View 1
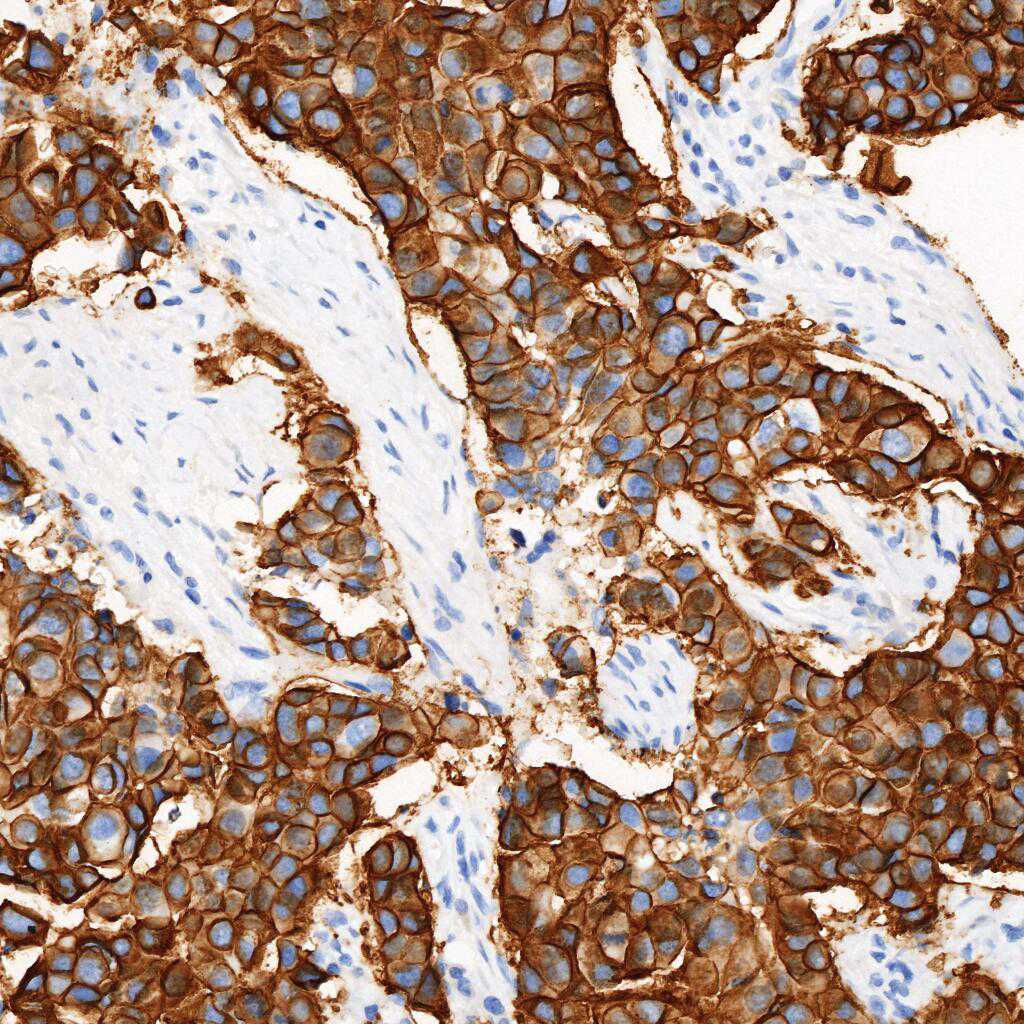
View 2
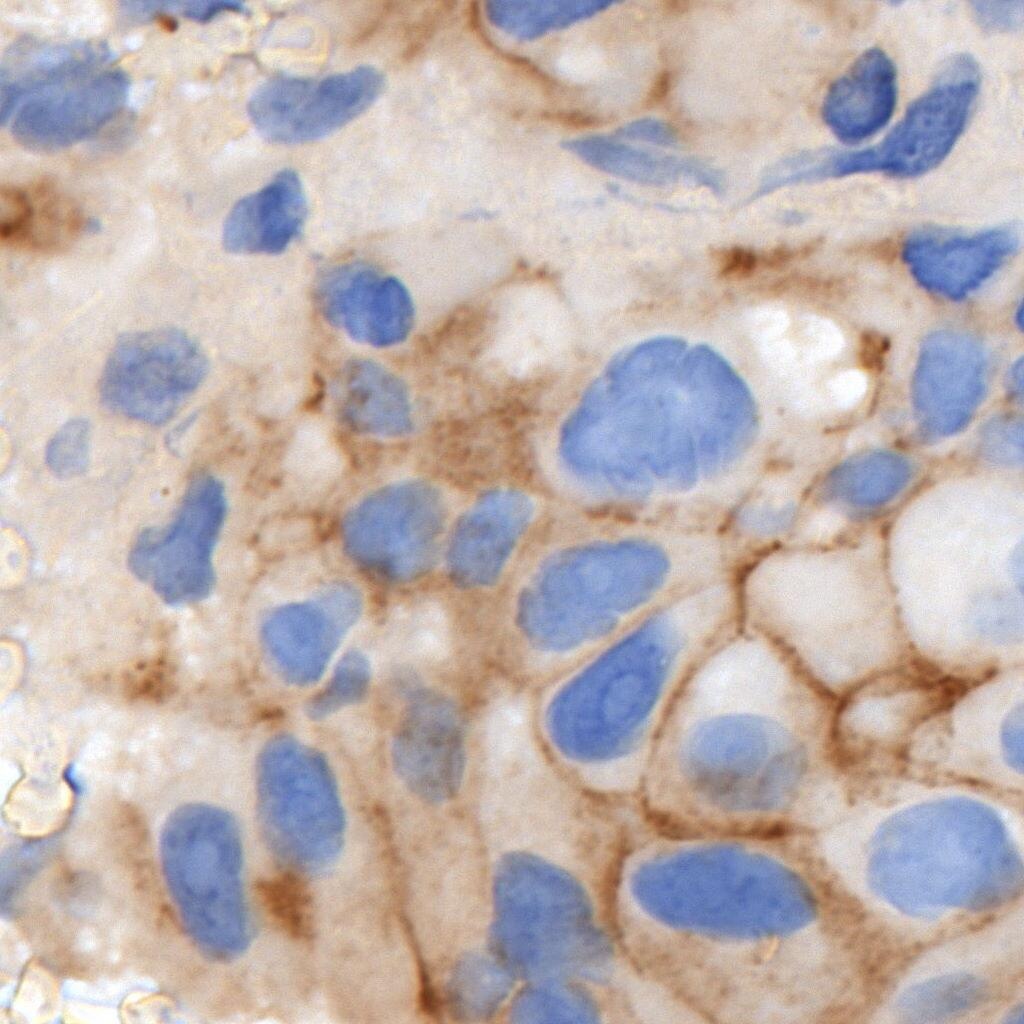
Breast cancer tissue stained for HER2.
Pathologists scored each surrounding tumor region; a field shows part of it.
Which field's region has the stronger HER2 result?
The region of View 1 (3+) scores higher than the region of View 2 (2+).
View 1: positive.
View 2: equivocal.